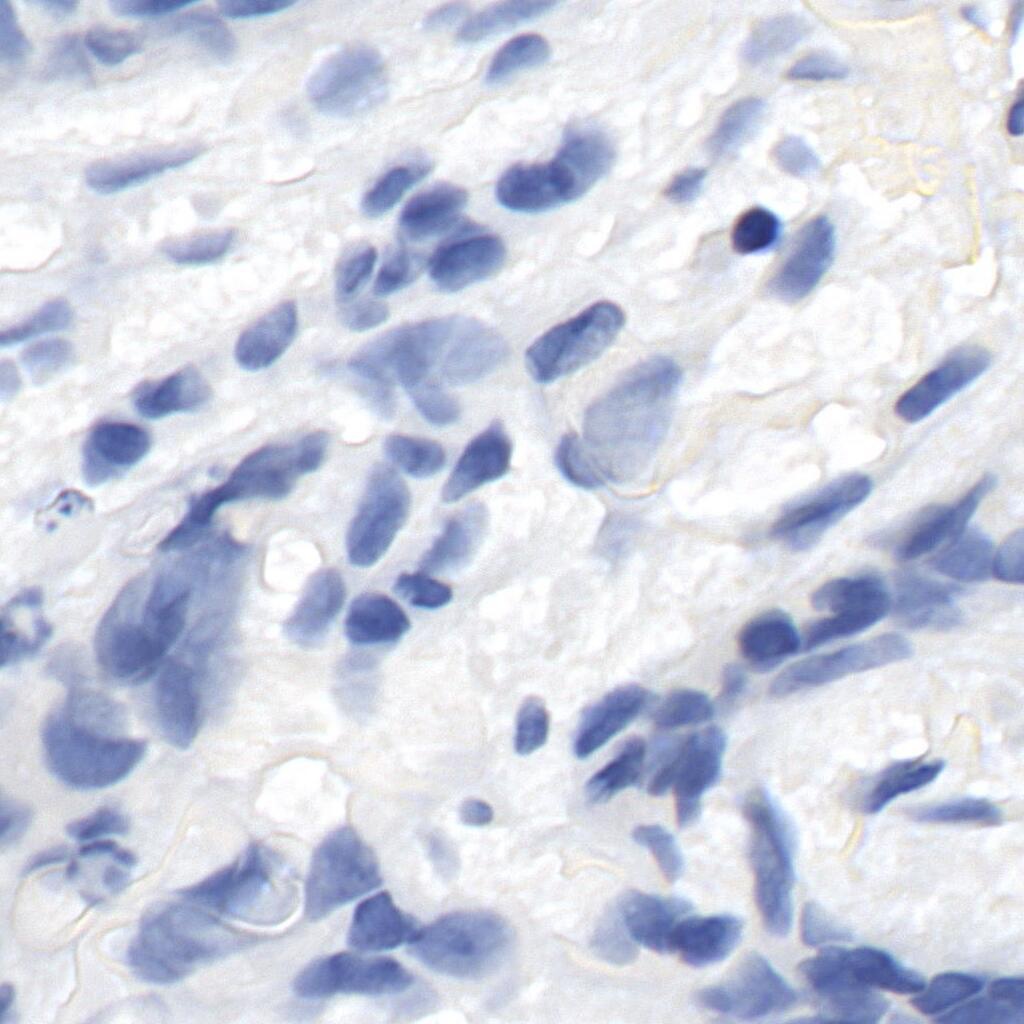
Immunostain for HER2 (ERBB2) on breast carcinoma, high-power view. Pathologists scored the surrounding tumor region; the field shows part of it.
{"region_her2_ihc_score": "0", "interpretation": "negative"}